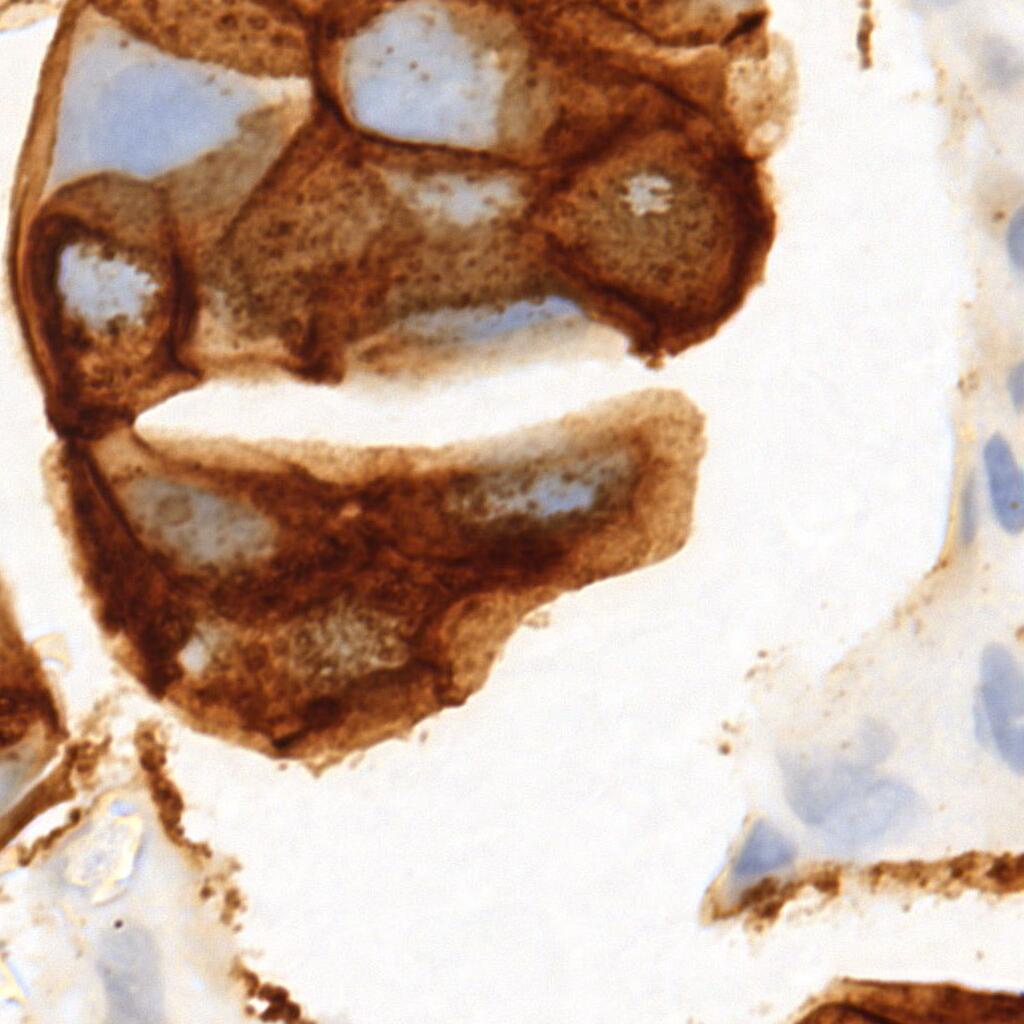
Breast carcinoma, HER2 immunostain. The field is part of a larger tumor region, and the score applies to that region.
Region's HER2 IHC score: 3+
Interpretation: positive